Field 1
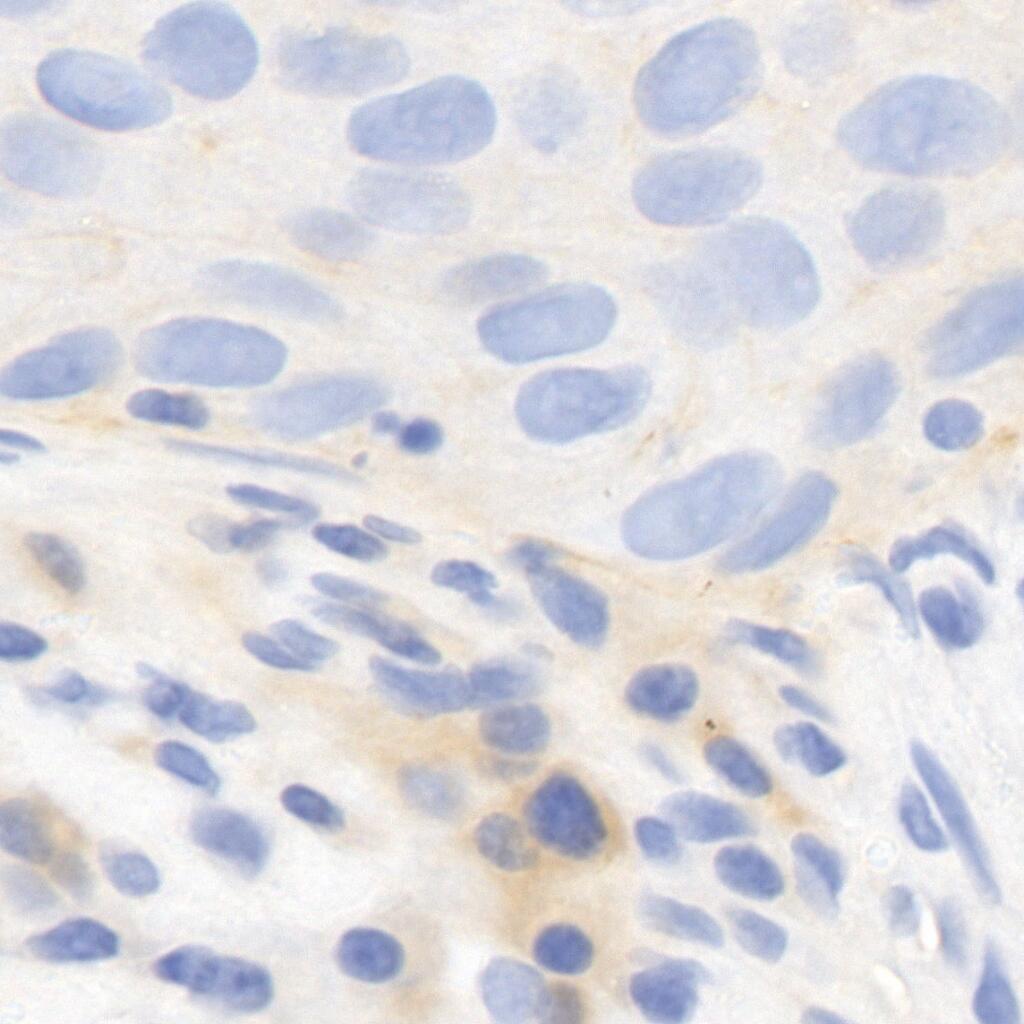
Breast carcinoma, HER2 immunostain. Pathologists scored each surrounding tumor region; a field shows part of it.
The region is negative for HER2 by immunohistochemistry (score 0).
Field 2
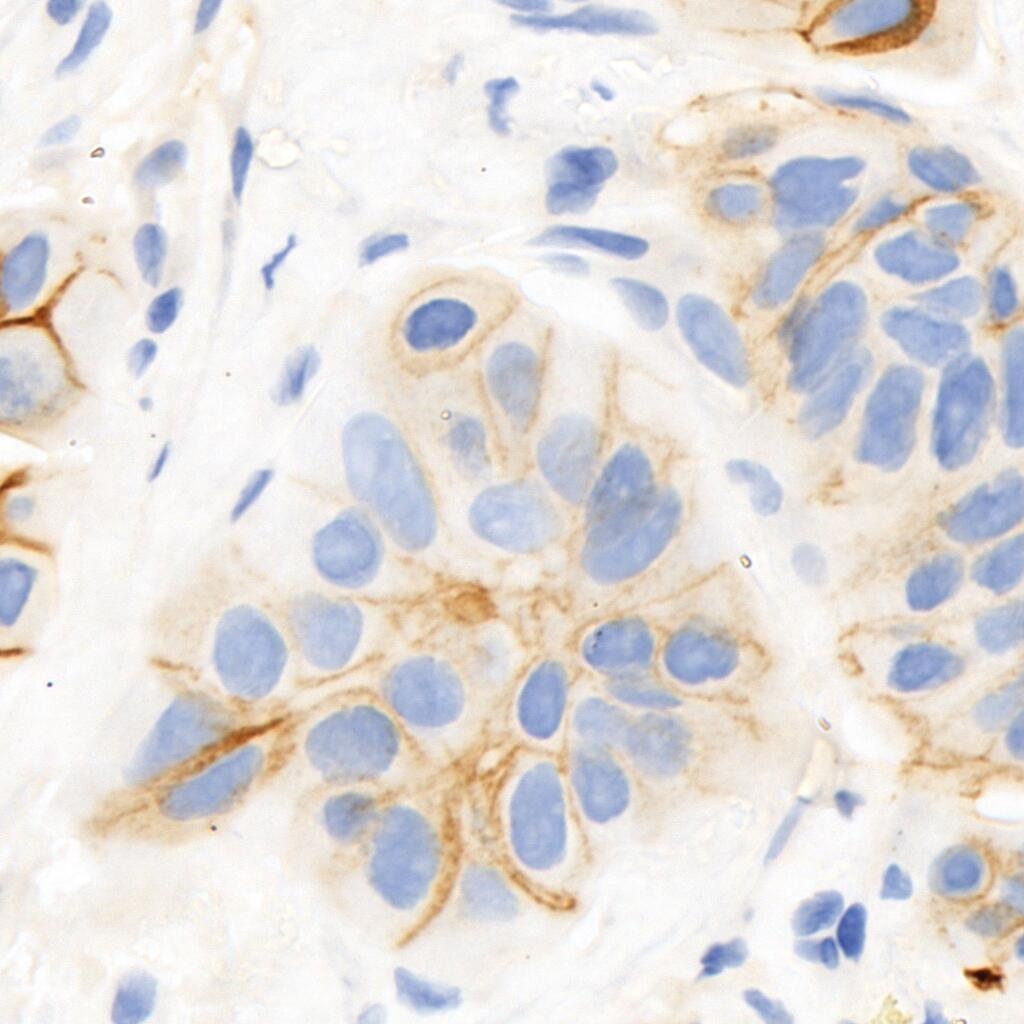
The region scores 2+, a score defined as weak to moderate circumferential membrane staining in over 10% of tumor cells. The result is equivocal.
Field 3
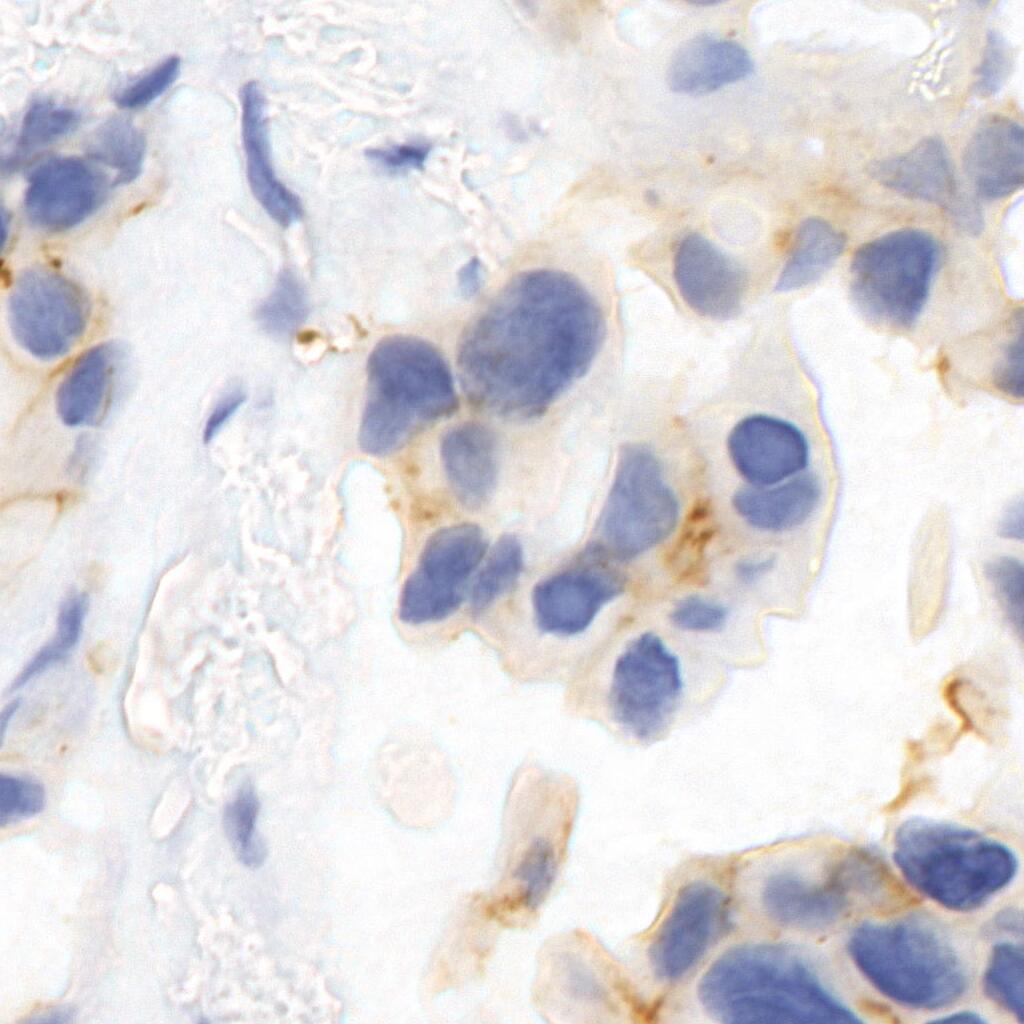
The region is negative for HER2 by immunohistochemistry (score 1+).